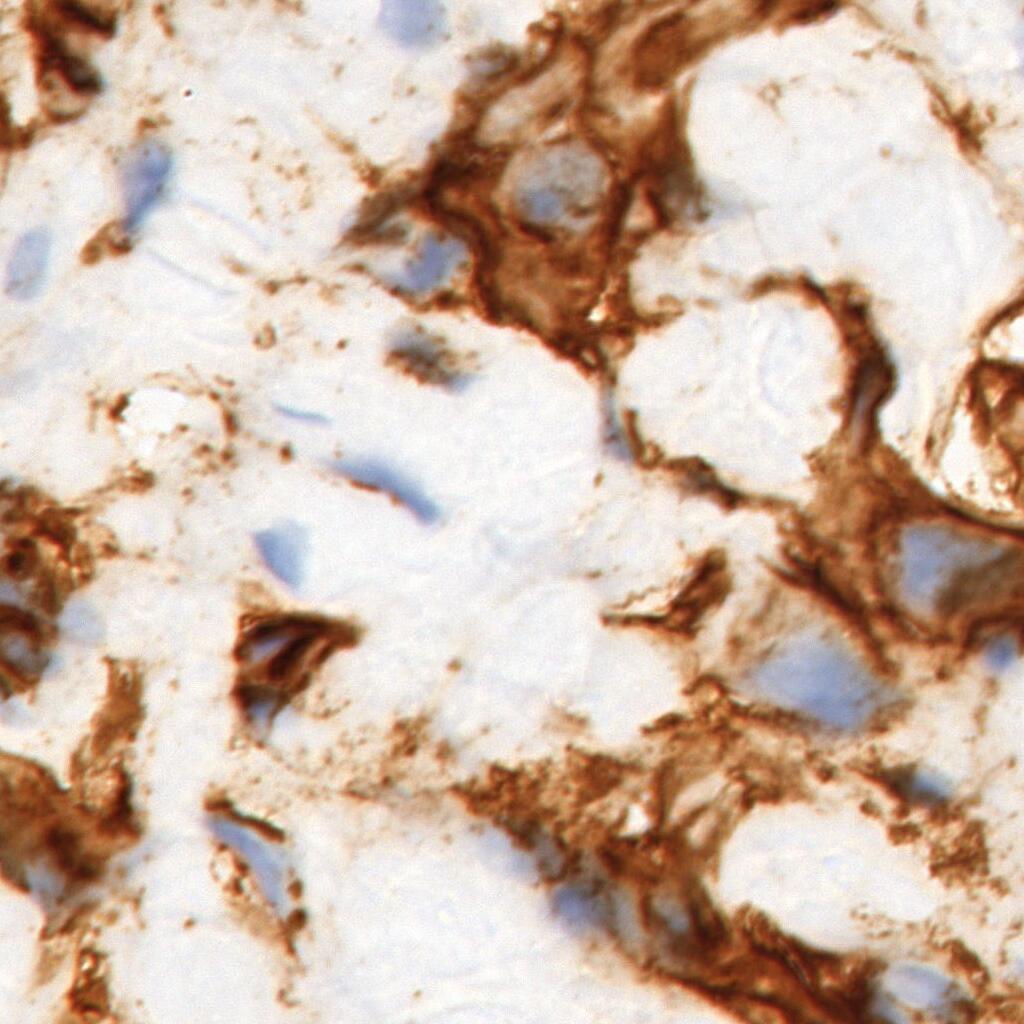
HER2 IHC of a breast tumor.
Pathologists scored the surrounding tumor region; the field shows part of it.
Region's HER2 IHC score: 3+
Interpretation: positive